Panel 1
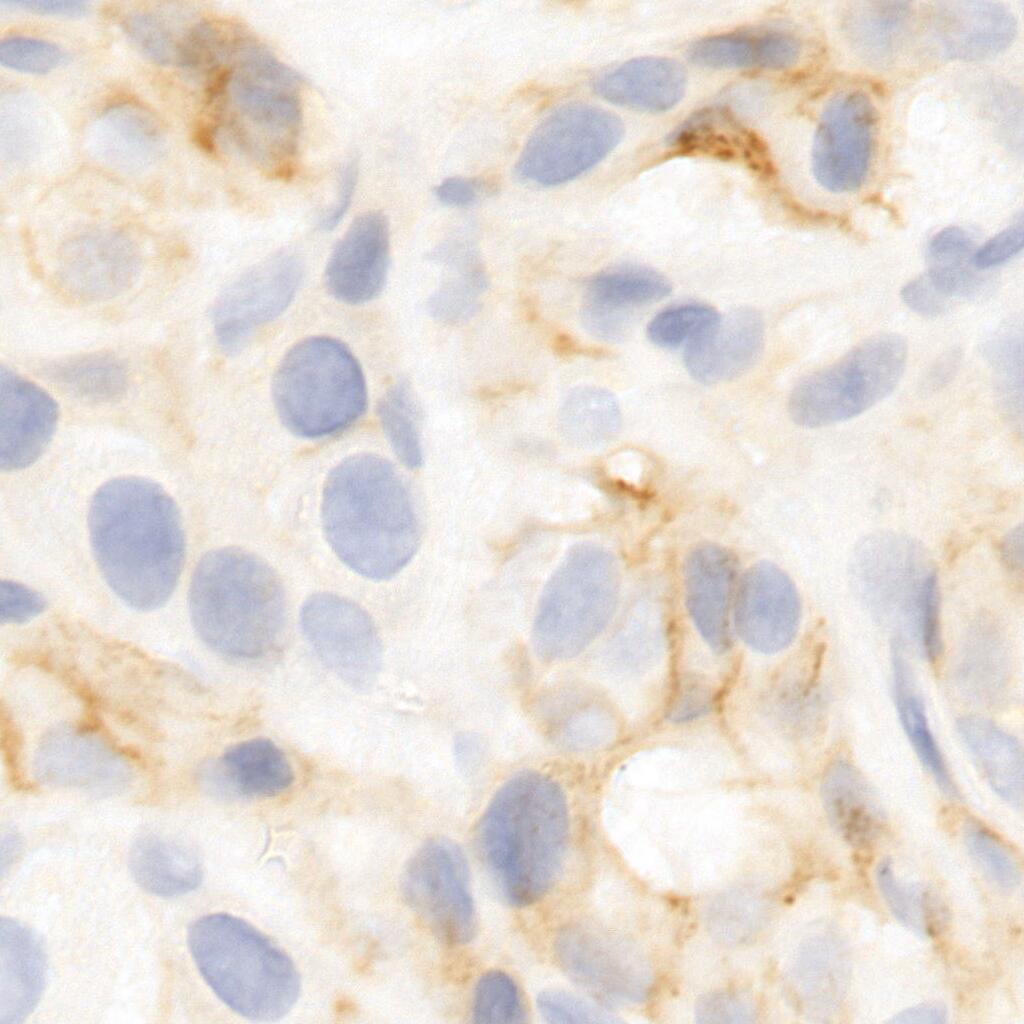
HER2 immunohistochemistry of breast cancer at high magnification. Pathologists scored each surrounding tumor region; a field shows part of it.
The region scores 1+, a score defined as faint or weak, incomplete membrane staining. The result is negative.
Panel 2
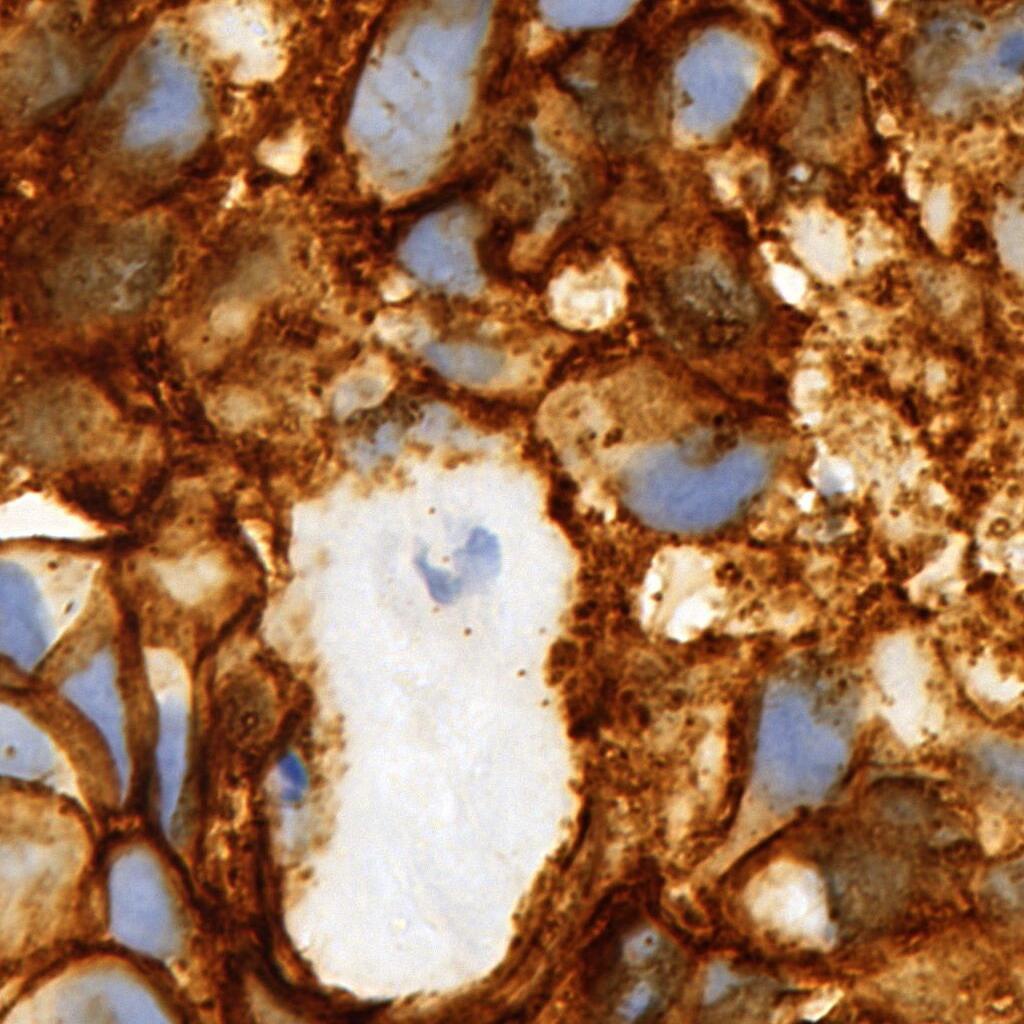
HER2 score of the region: 3+ (positive).